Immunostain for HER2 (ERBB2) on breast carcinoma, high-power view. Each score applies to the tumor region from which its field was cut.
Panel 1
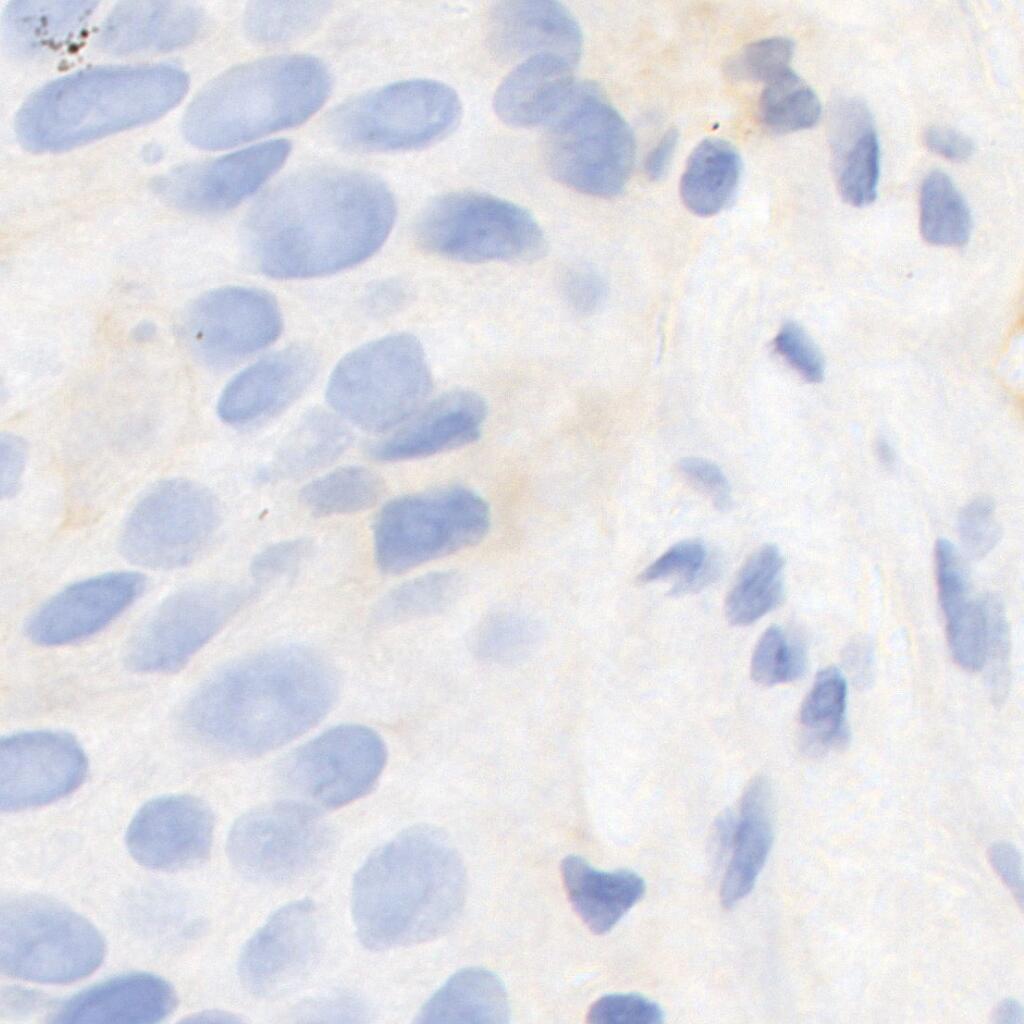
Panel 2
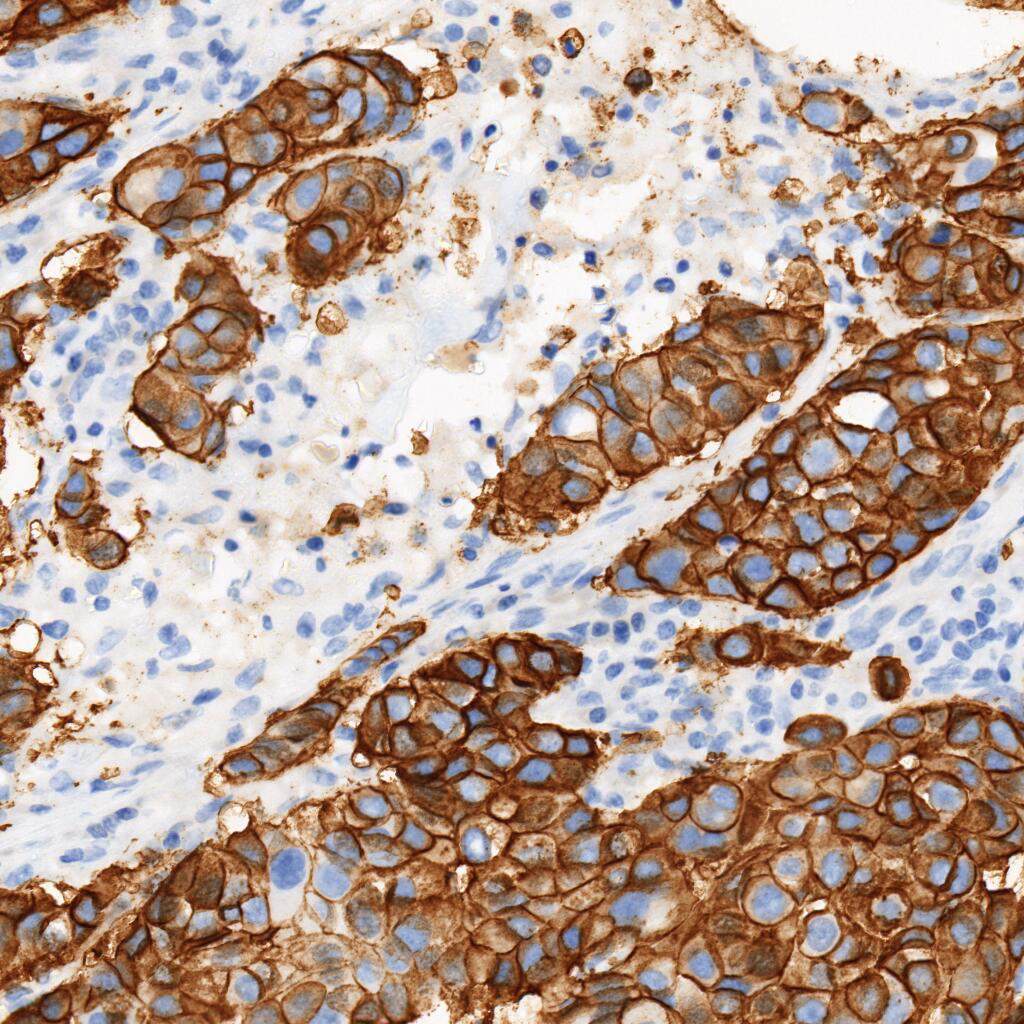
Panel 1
{"region_her2_ihc_score": "0", "interpretation": "negative"}
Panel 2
{"region_her2_ihc_score": "3+", "interpretation": "positive"}